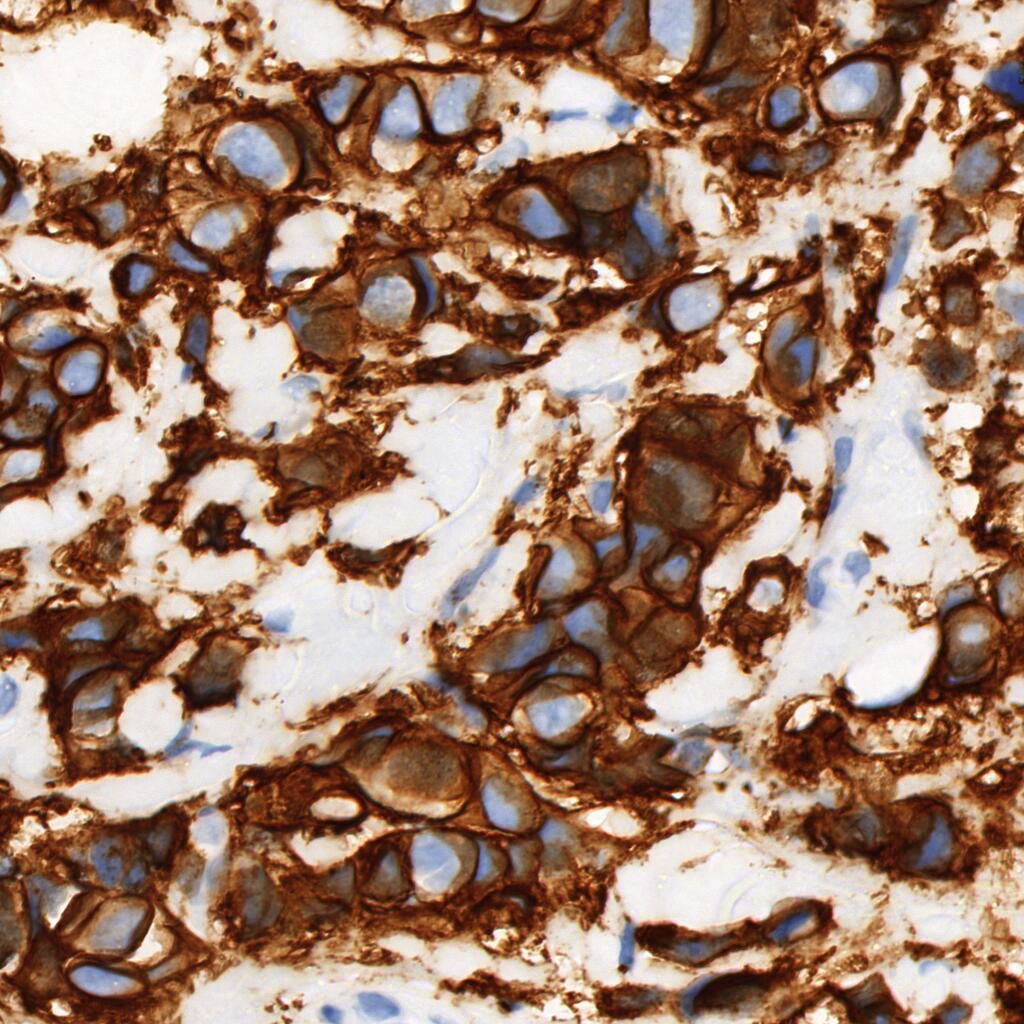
Breast cancer tissue stained for HER2.
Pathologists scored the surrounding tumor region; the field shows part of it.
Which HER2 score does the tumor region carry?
The region scores 3+, a score defined as intense, complete circumferential membrane staining in over 10% of tumor cells. The result is positive.